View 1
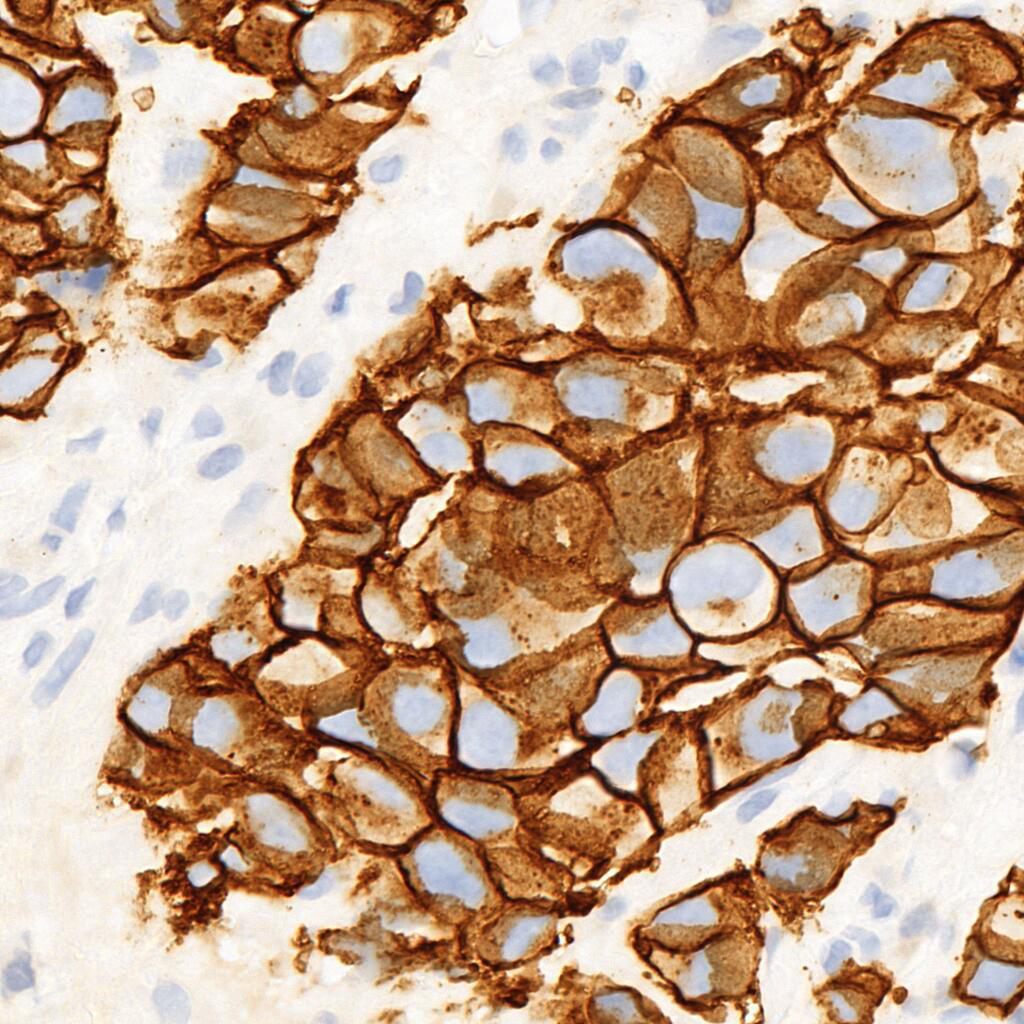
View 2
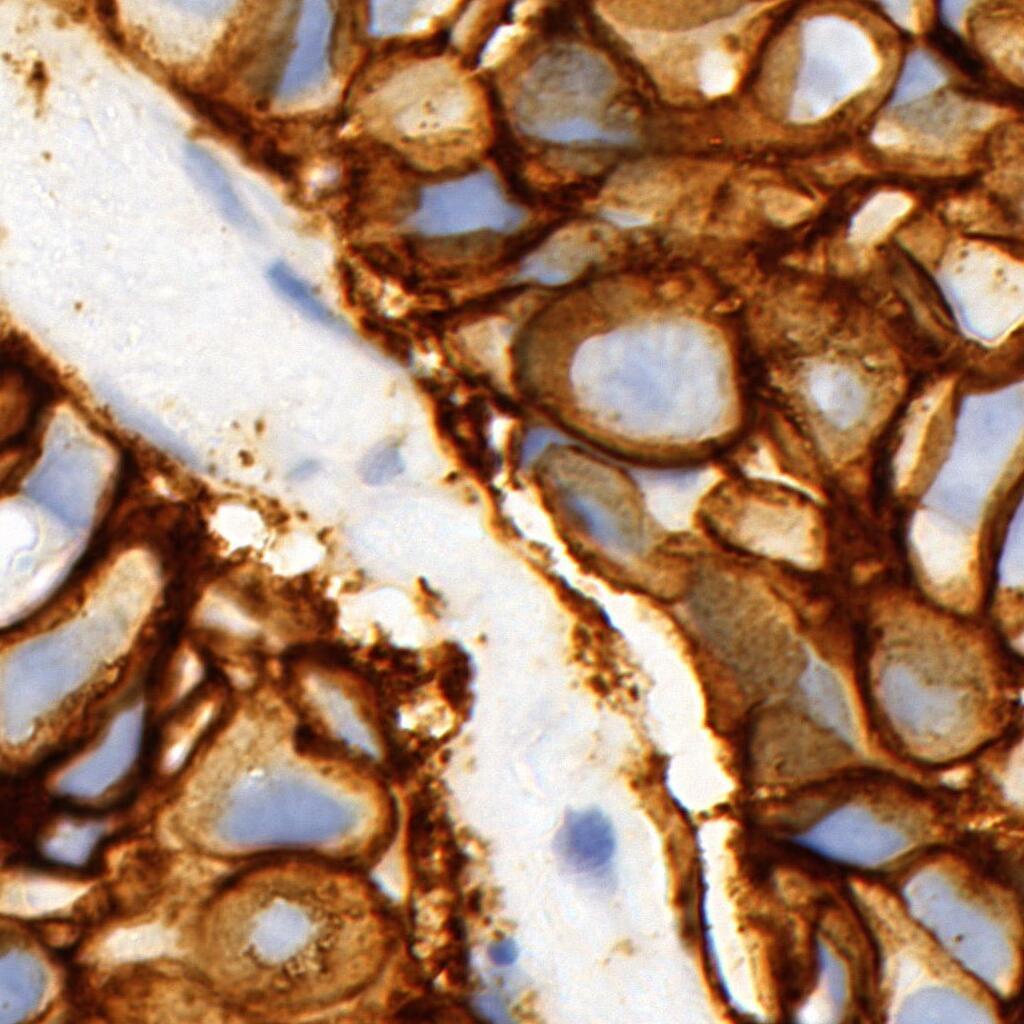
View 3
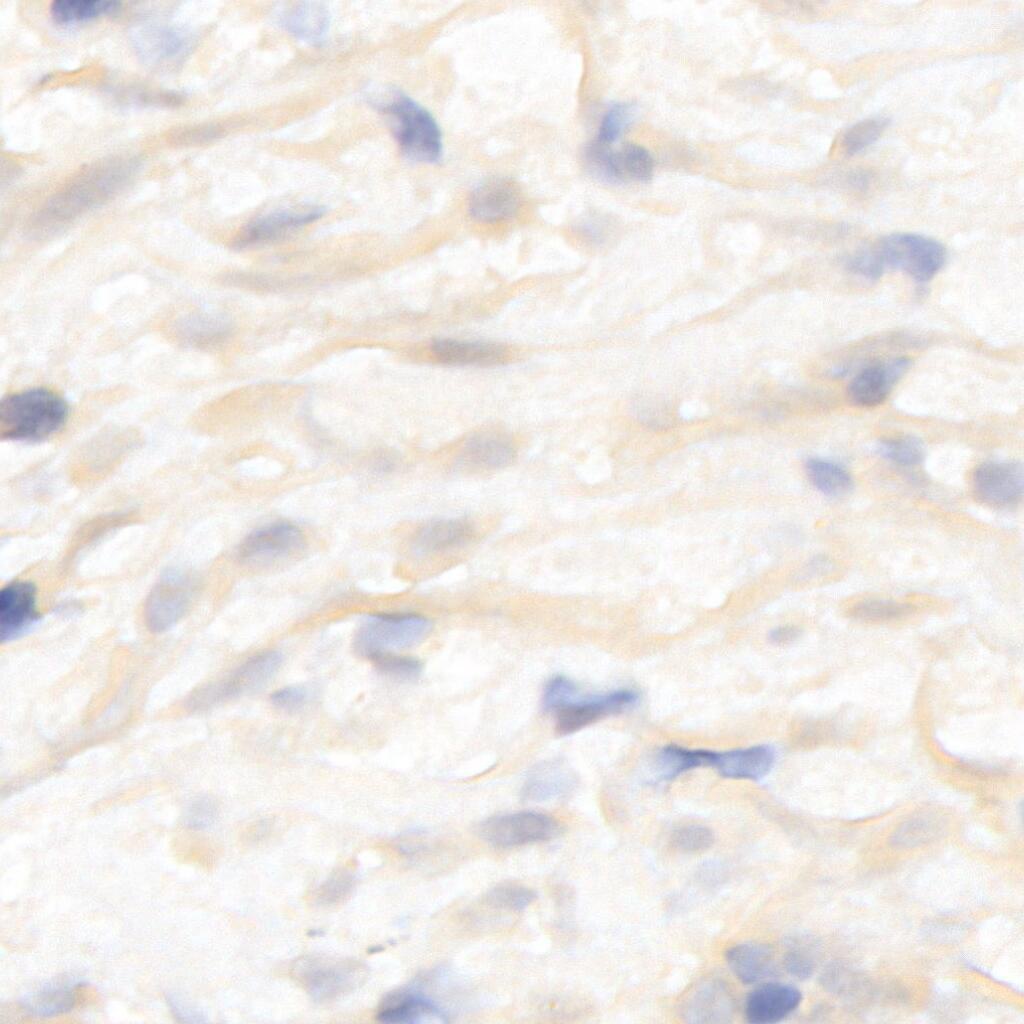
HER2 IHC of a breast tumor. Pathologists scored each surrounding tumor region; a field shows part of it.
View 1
{"region_her2_ihc_score": "3+", "interpretation": "positive"}
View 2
{"region_her2_ihc_score": "3+", "interpretation": "positive"}
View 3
{"region_her2_ihc_score": "0", "interpretation": "negative"}